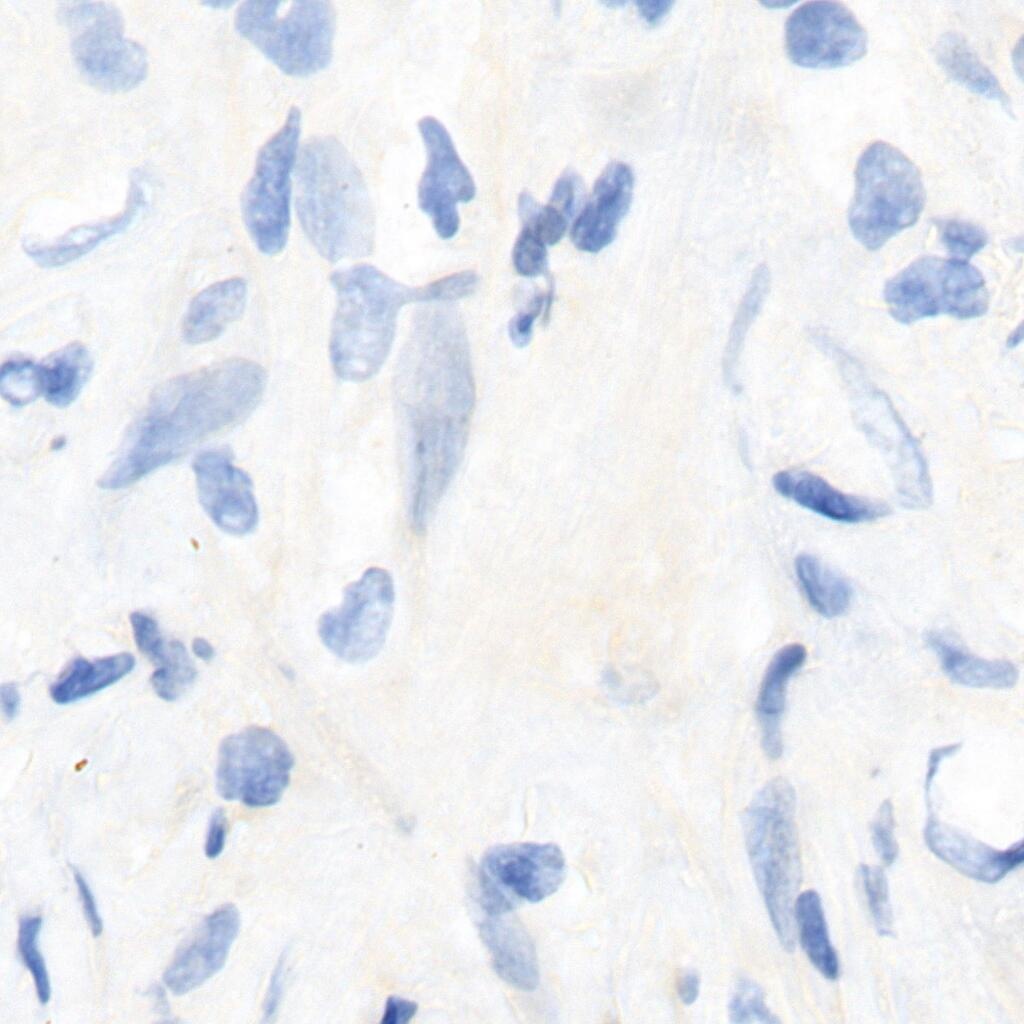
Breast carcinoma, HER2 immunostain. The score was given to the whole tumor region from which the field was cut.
The region is negative for HER2 by immunohistochemistry (score 0).